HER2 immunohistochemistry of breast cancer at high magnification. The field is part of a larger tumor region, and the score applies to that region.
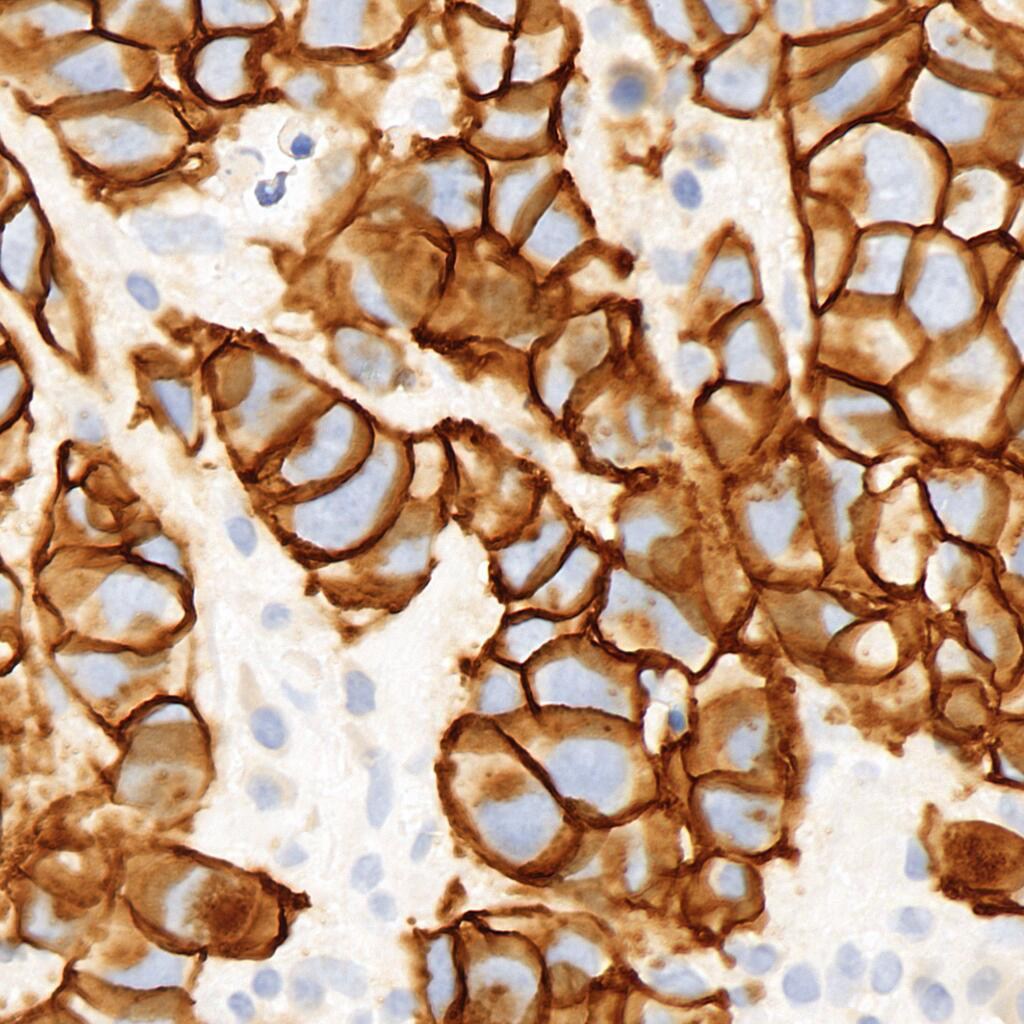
HER2 score of the region: 3+
Interpretation: positive